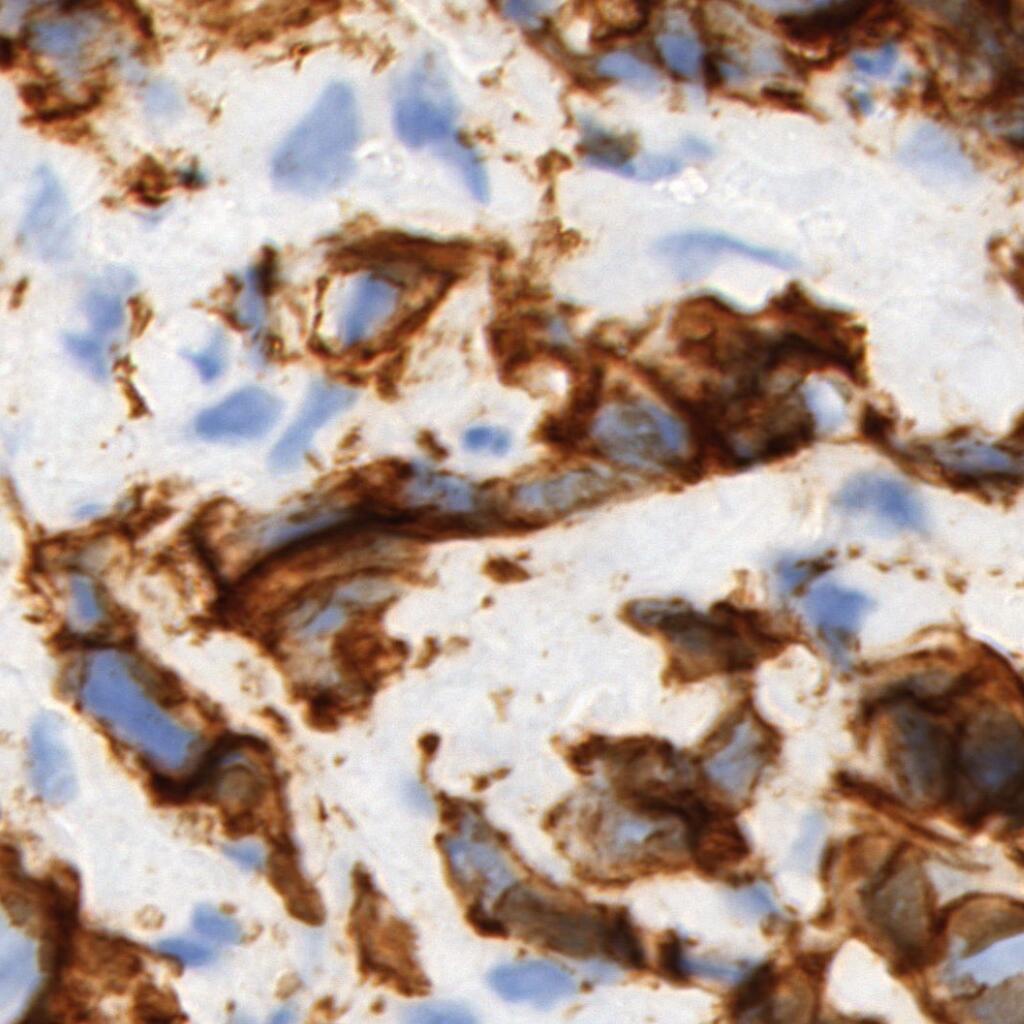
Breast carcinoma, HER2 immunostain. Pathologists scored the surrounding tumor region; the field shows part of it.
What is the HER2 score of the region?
HER2 score of the region: 3+, positive.